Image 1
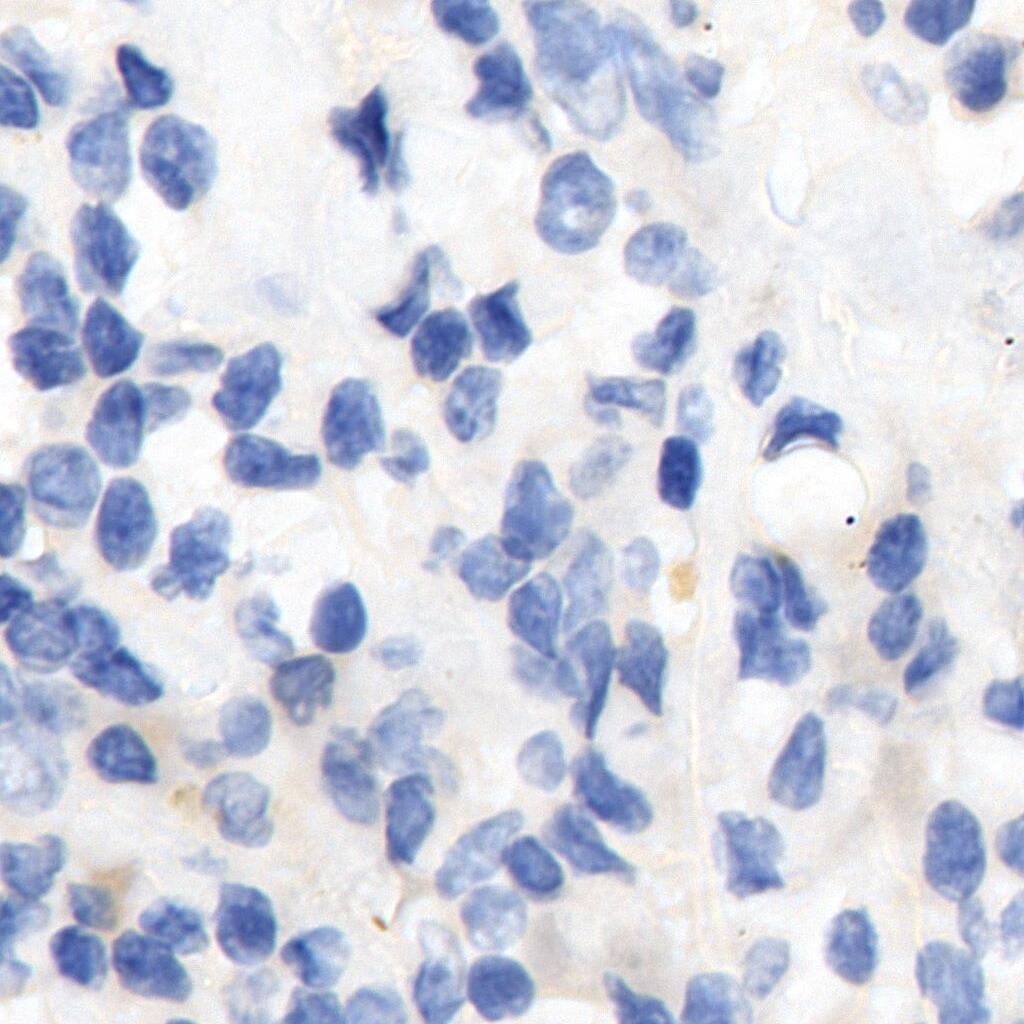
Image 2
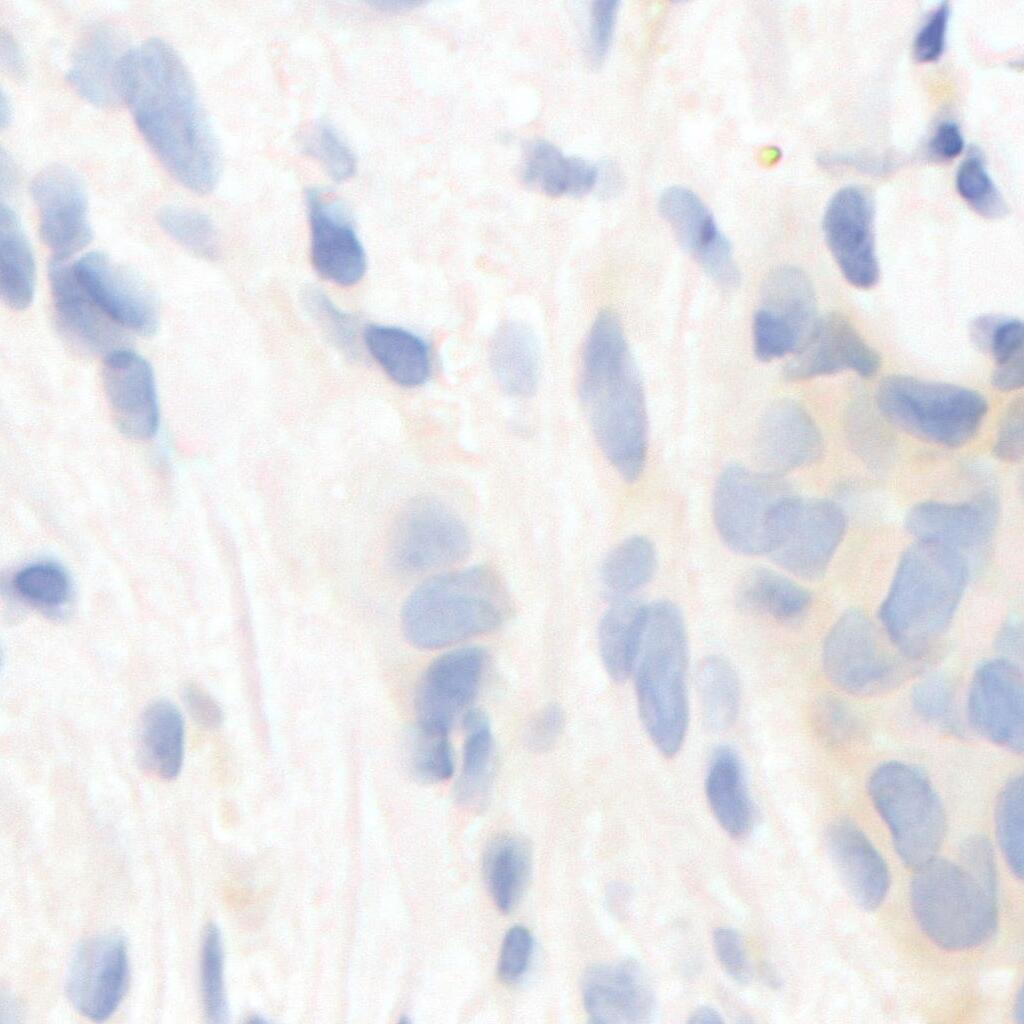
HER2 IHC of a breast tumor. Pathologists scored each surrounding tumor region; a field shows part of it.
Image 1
The region scores 0, which is negative.
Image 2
HER2 score of the region: 0 (negative).